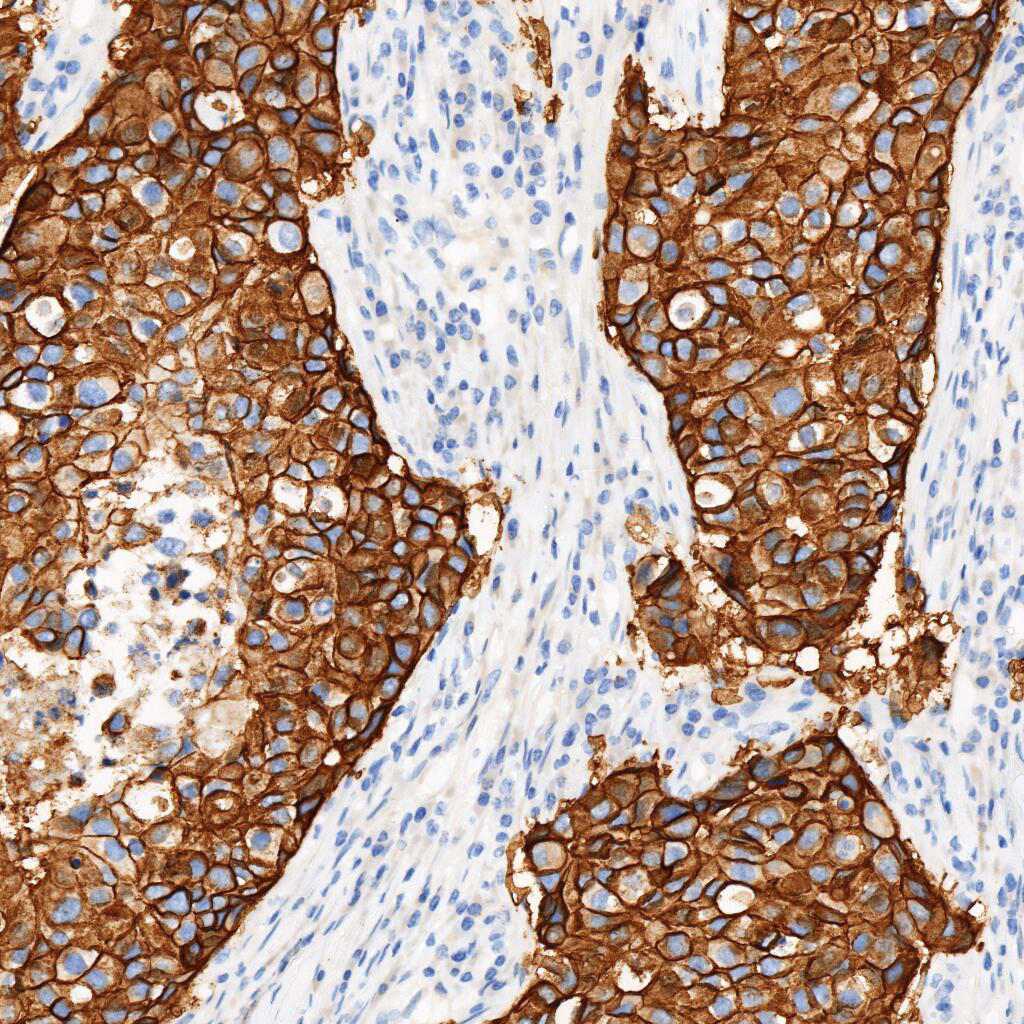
Breast carcinoma, HER2 immunostain.
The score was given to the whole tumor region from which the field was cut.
{"region_her2_ihc_score": "3+", "interpretation": "positive"}